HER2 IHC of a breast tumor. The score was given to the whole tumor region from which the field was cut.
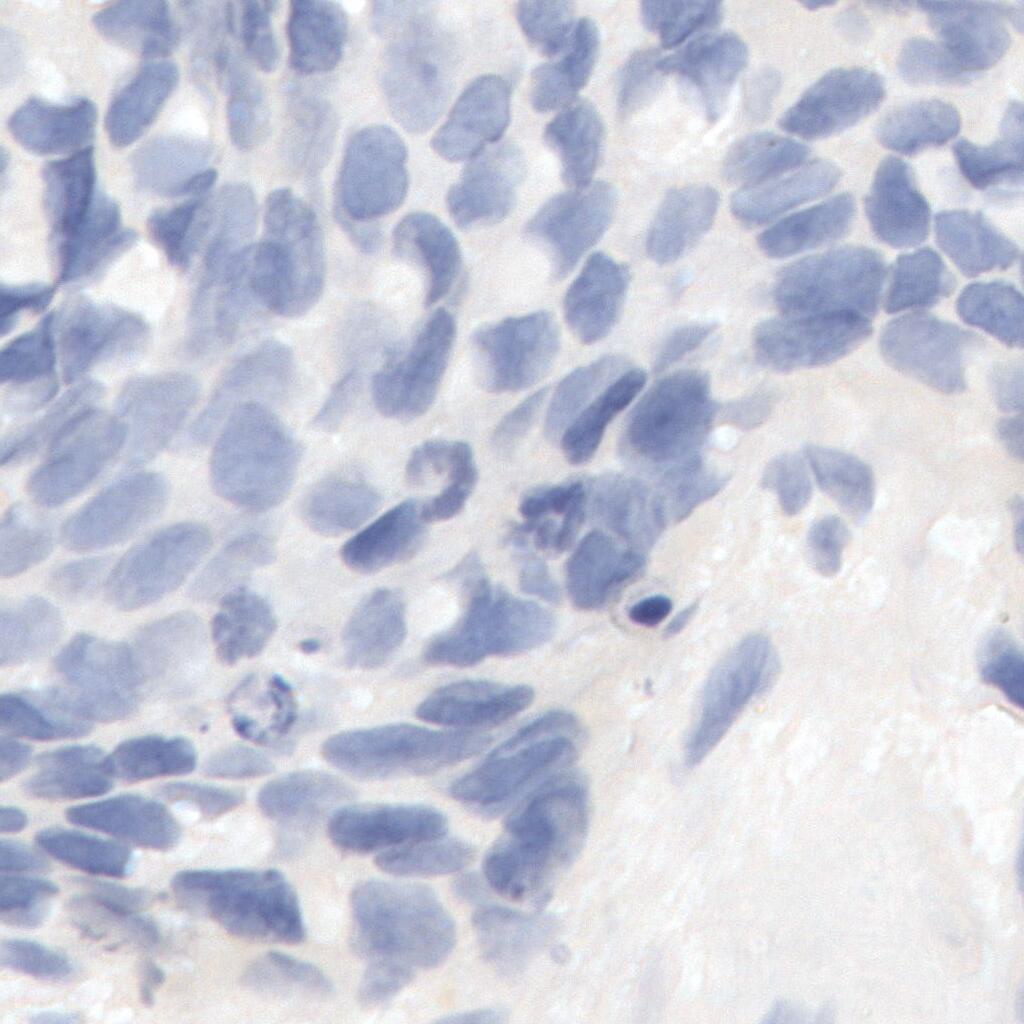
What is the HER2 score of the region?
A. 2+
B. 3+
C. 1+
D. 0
D. 0